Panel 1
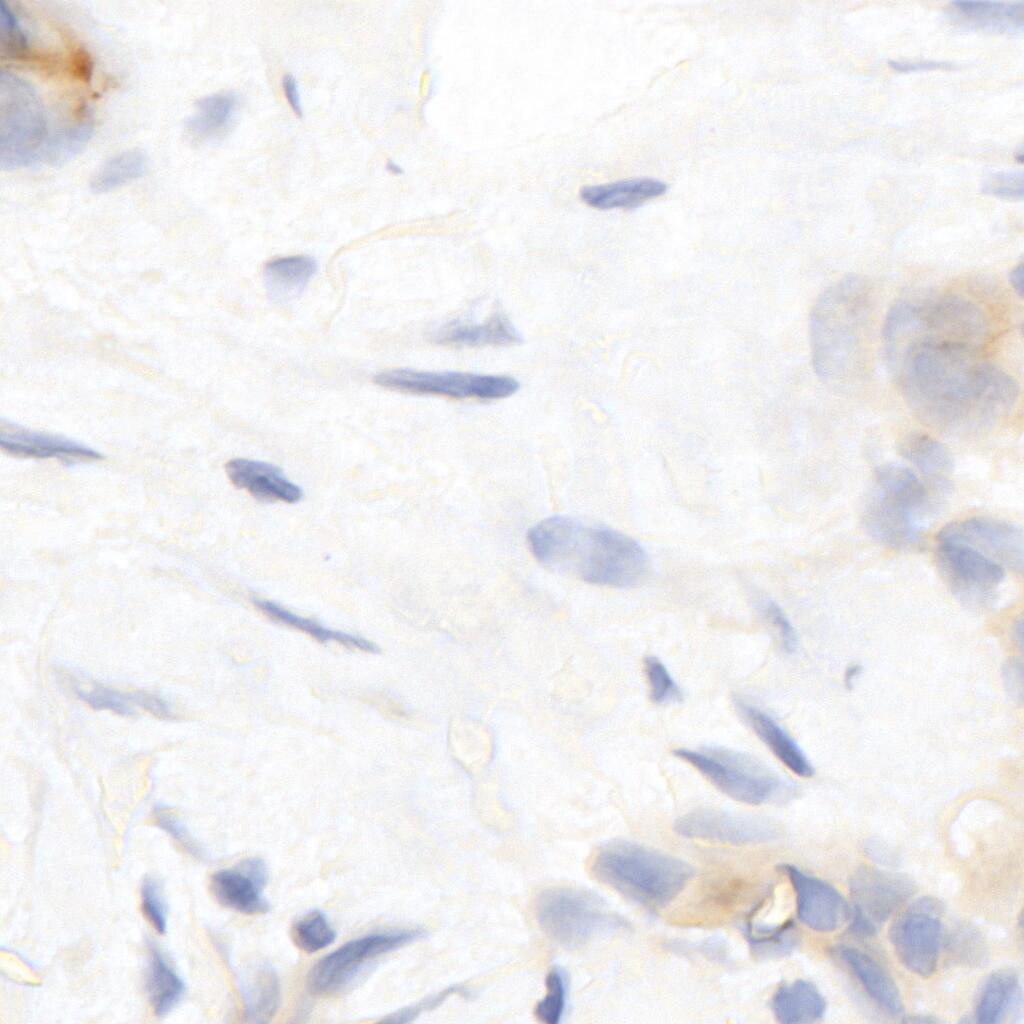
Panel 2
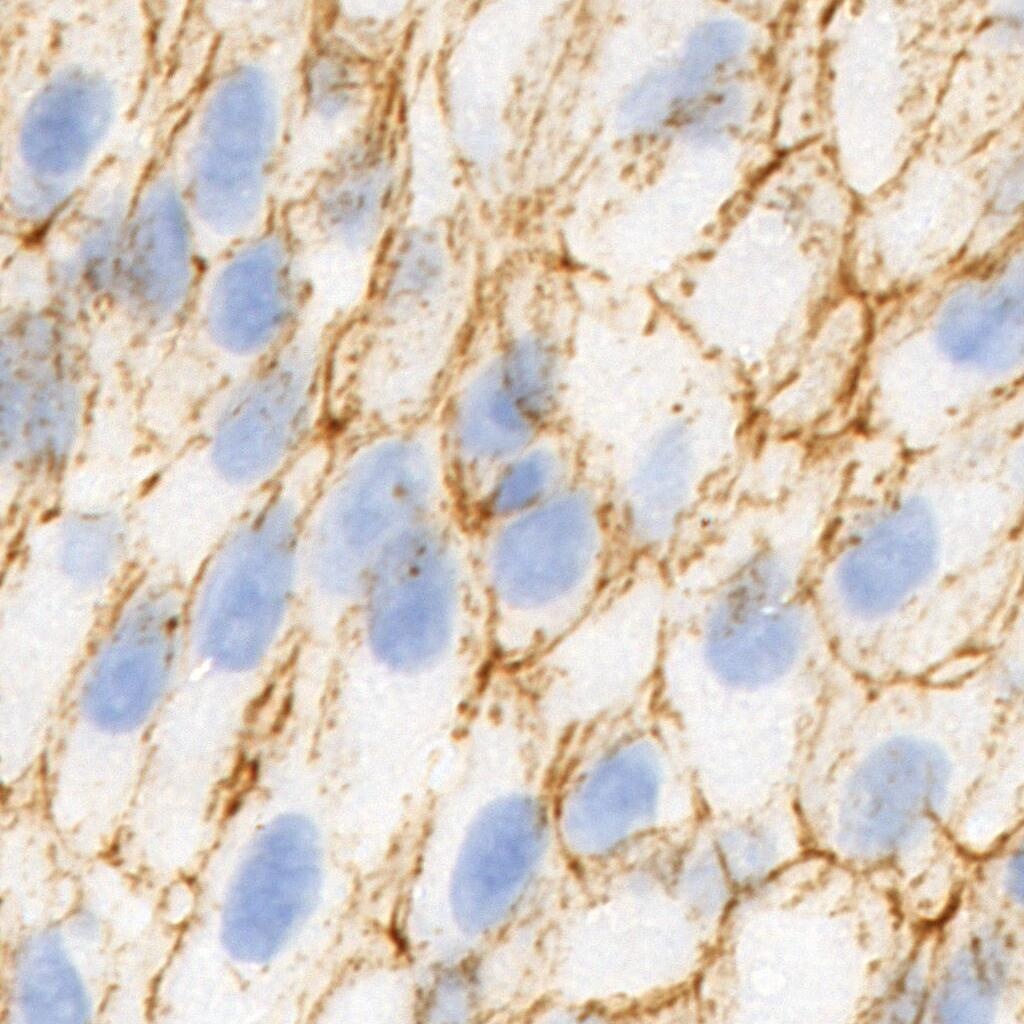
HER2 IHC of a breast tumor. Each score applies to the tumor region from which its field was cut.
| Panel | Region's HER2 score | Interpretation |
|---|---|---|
| 1 | 1+ | negative |
| 2 | 2+ | equivocal |